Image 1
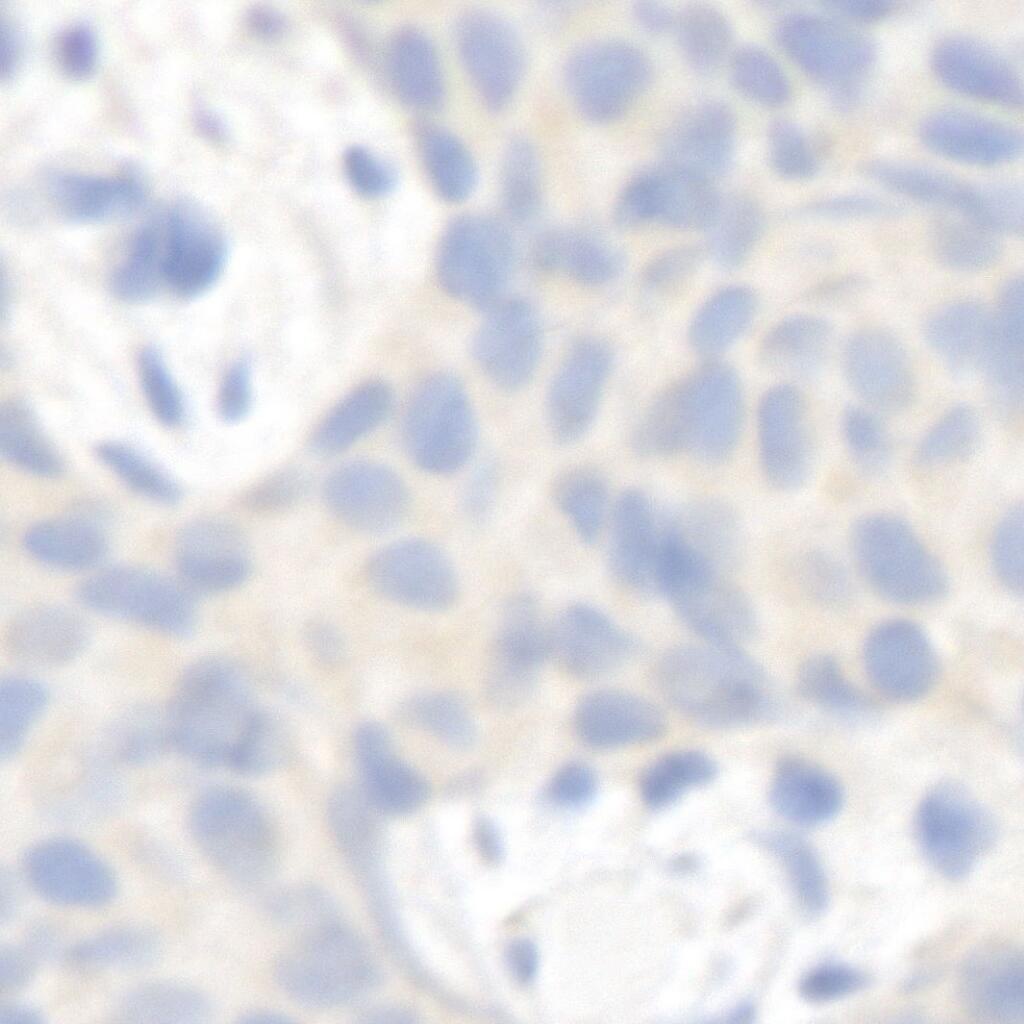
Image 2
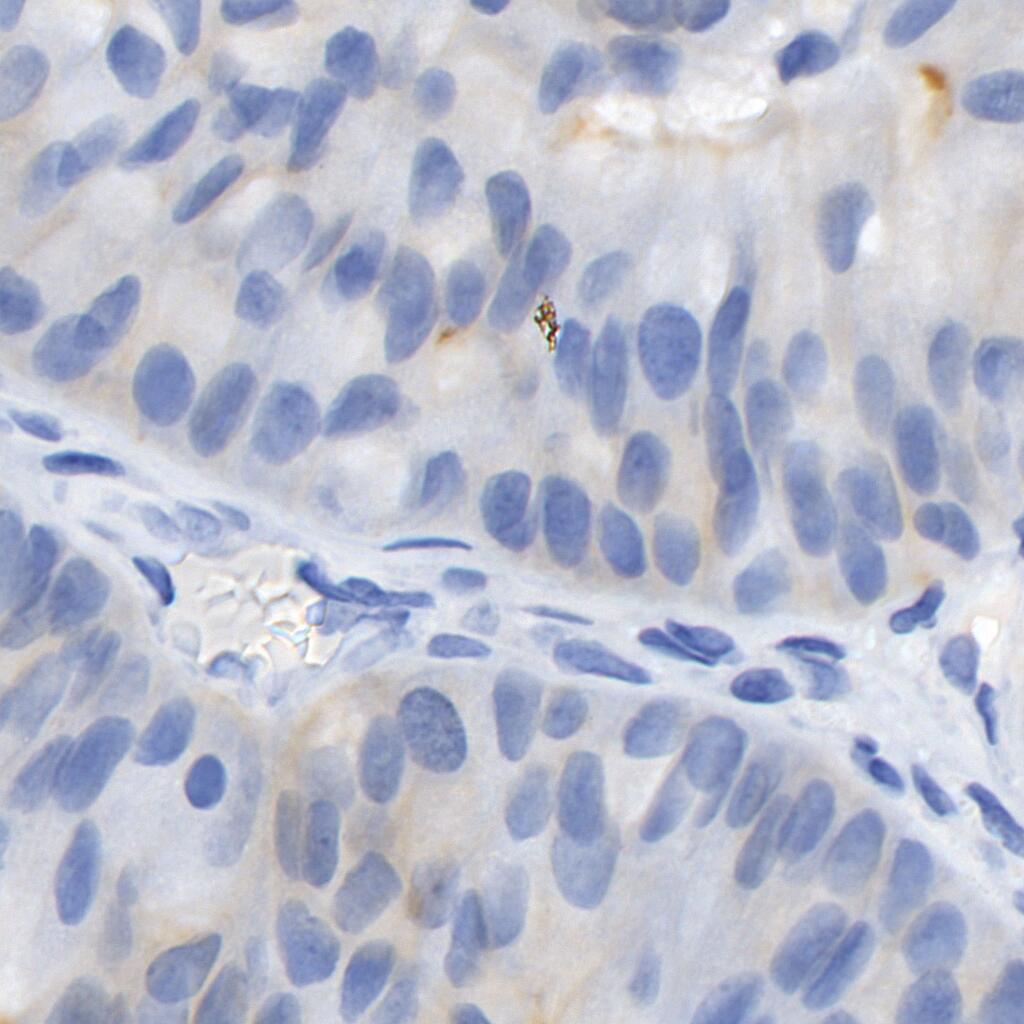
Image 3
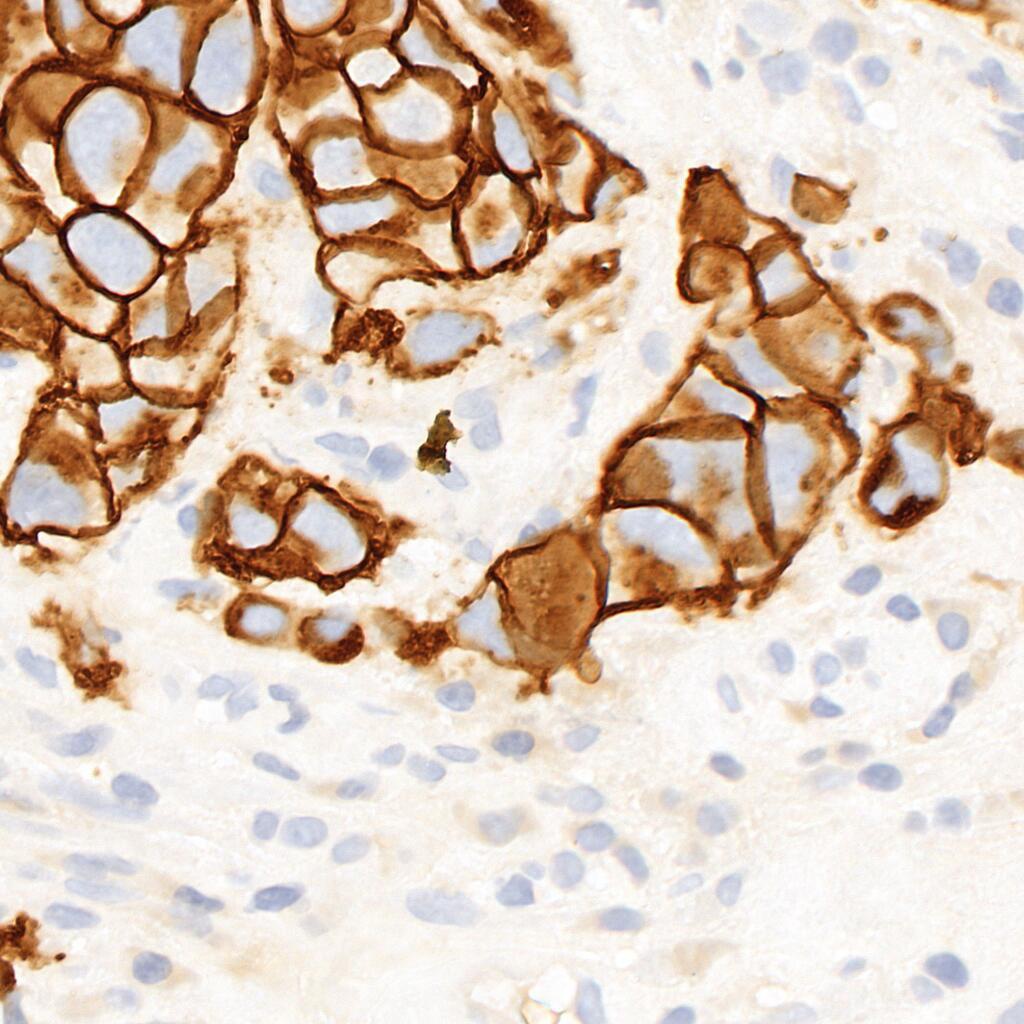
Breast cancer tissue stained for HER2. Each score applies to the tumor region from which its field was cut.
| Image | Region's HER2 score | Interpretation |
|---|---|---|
| 1 | 0 | negative |
| 2 | 0 | negative |
| 3 | 3+ | positive |